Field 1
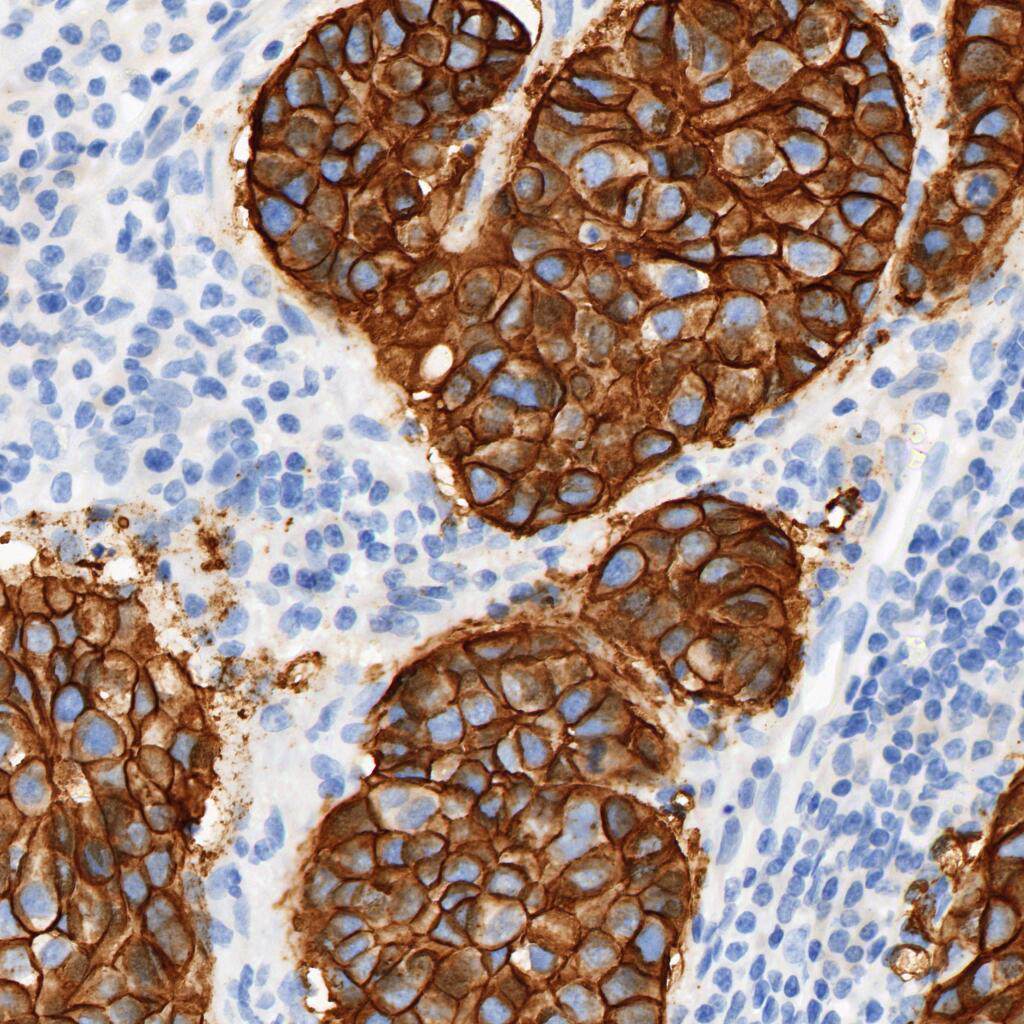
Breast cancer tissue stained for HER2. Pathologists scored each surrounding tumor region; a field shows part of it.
Region's HER2 IHC score: 3+
Interpretation: positive
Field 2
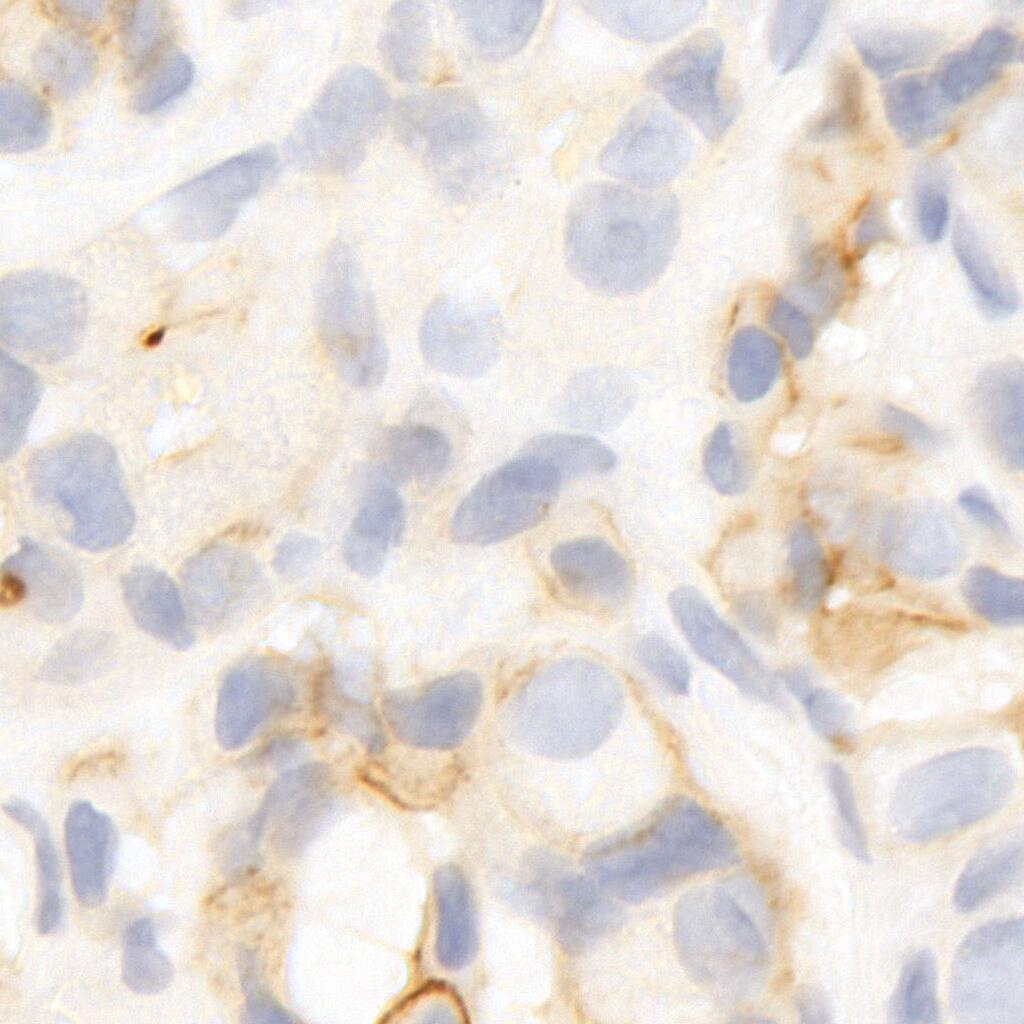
IHC score of the tumor region: 1+
Interpretation: negative
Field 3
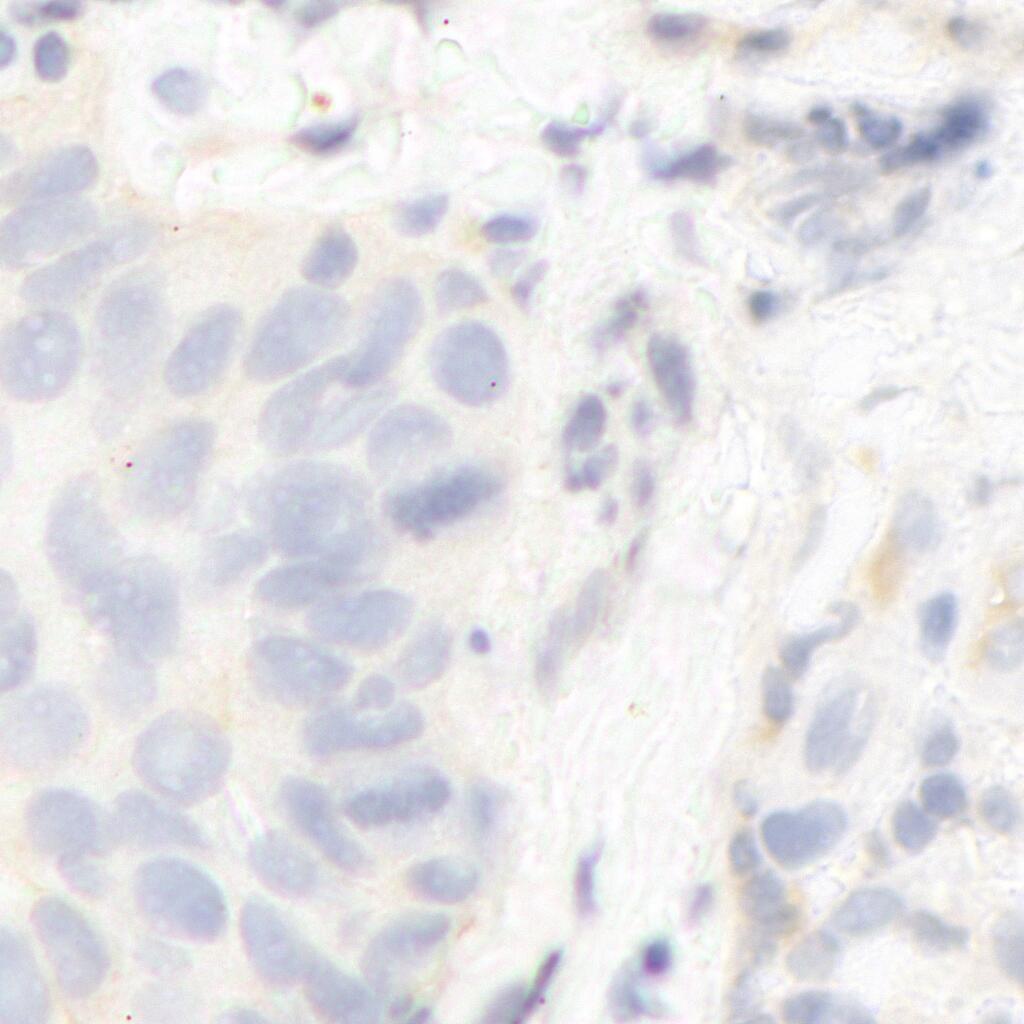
IHC score of the tumor region: 0
Interpretation: negative